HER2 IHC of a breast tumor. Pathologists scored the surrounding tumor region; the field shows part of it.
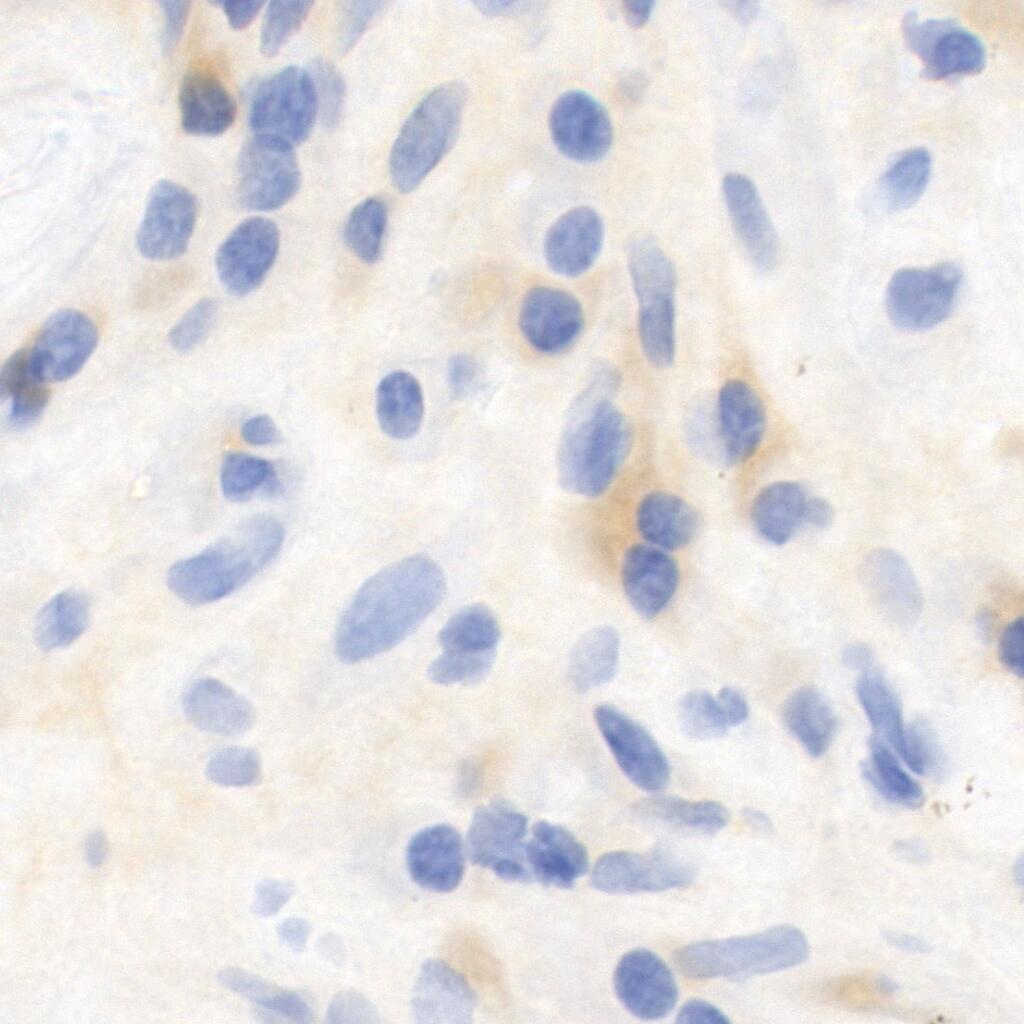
IHC score of the tumor region: 0
Interpretation: negative